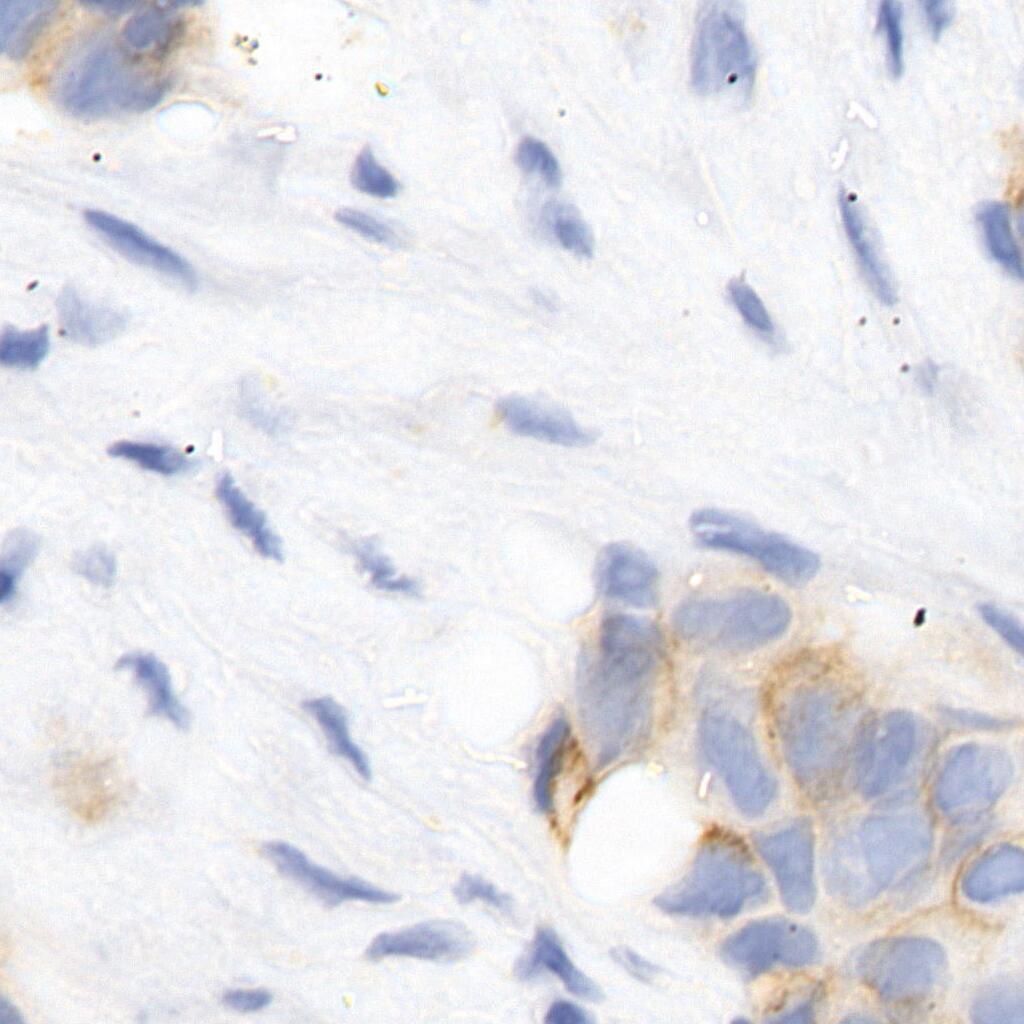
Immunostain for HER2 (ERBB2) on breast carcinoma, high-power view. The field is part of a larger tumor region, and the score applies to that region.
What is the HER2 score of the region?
HER2 score of the region: 1+, negative. This score means faint or weak, incomplete membrane staining.